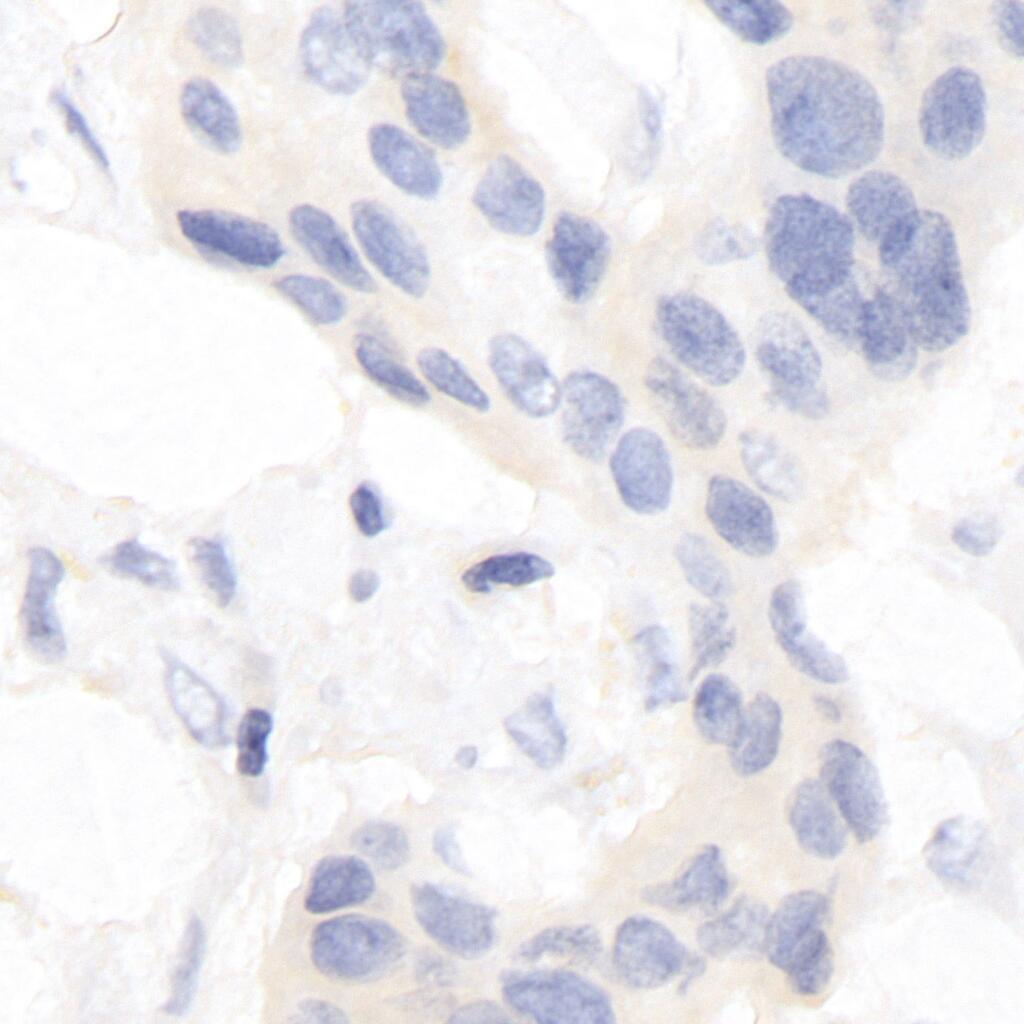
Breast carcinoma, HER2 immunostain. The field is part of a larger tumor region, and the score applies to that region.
Region's HER2 IHC score: 0 (negative).